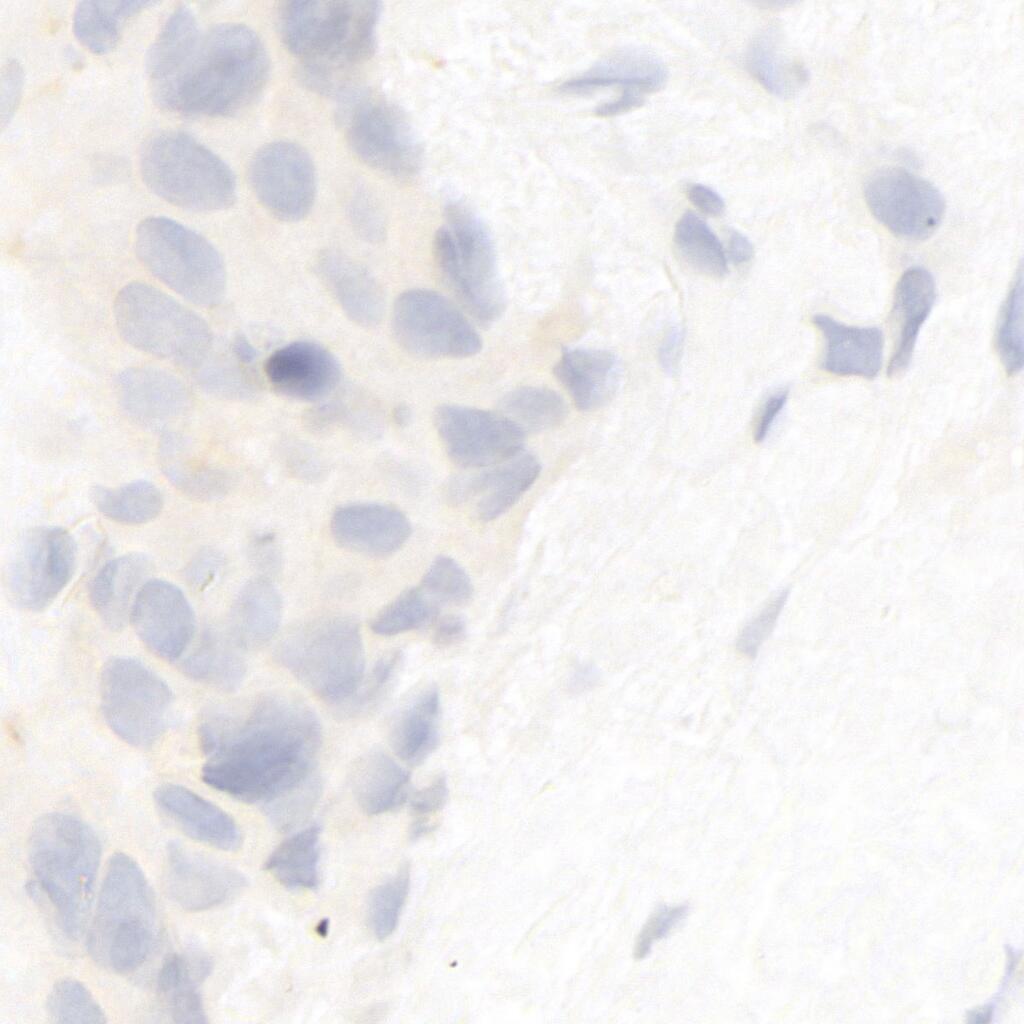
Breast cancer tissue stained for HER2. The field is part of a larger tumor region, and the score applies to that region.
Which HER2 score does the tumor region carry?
The region scores 0, which is negative. A patient's HER2 score is read over the whole tumor, not one field.